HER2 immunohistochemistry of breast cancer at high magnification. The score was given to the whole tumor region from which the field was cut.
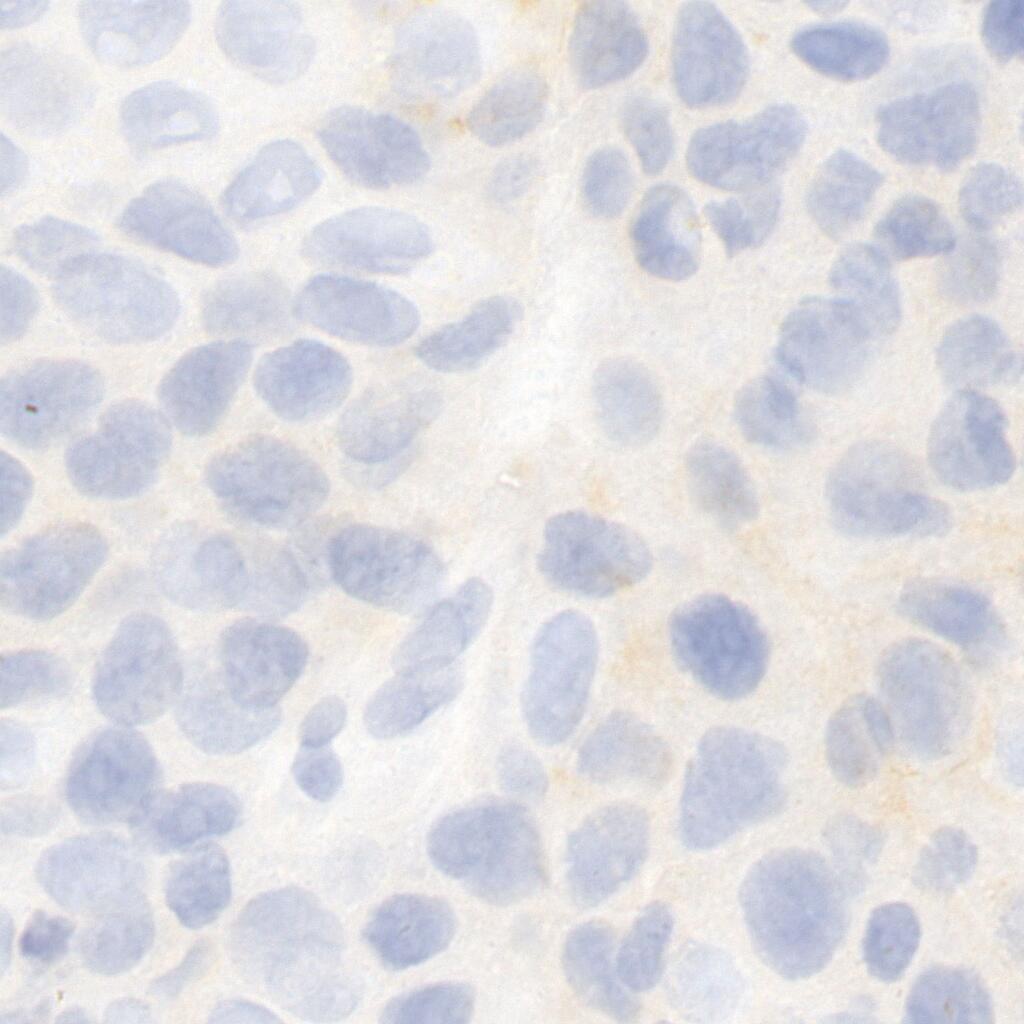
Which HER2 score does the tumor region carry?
The region scores 0, which is negative. A patient's HER2 score is read over the whole tumor, not one field.